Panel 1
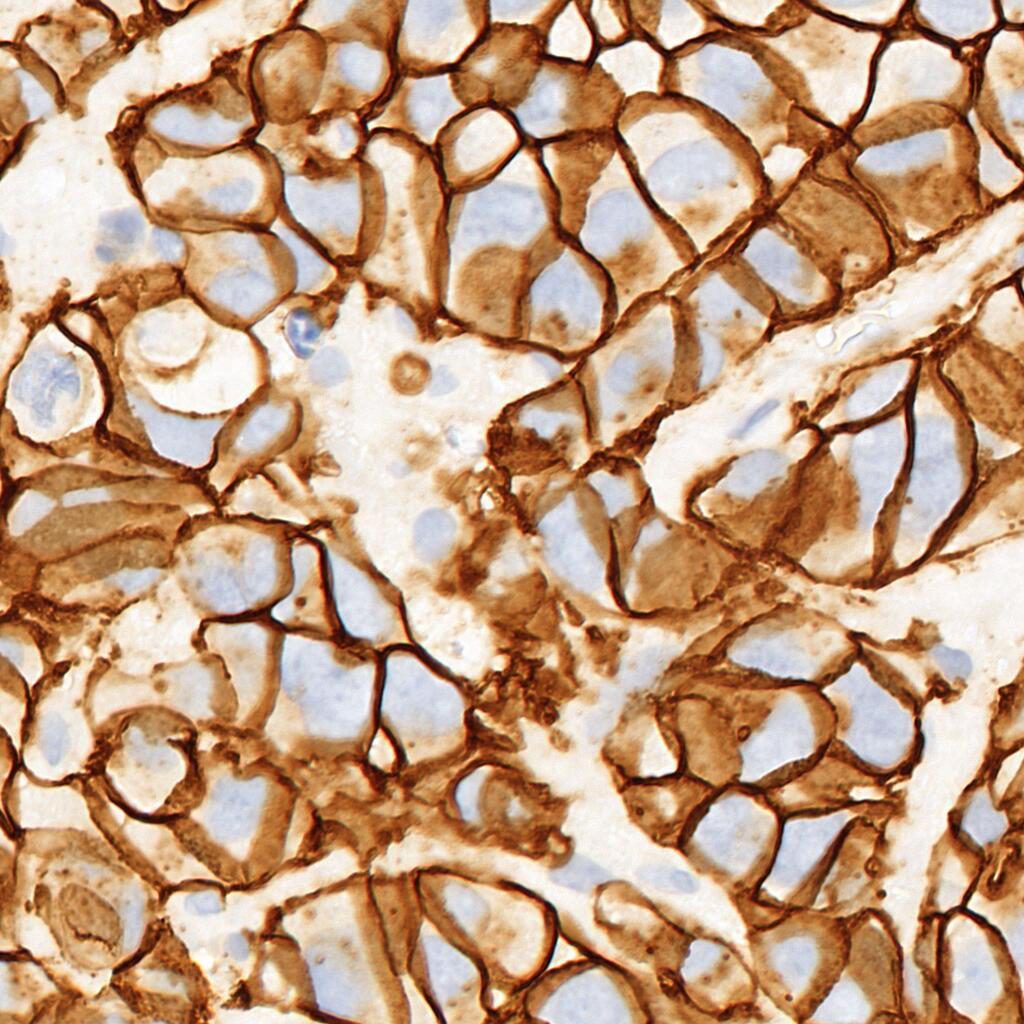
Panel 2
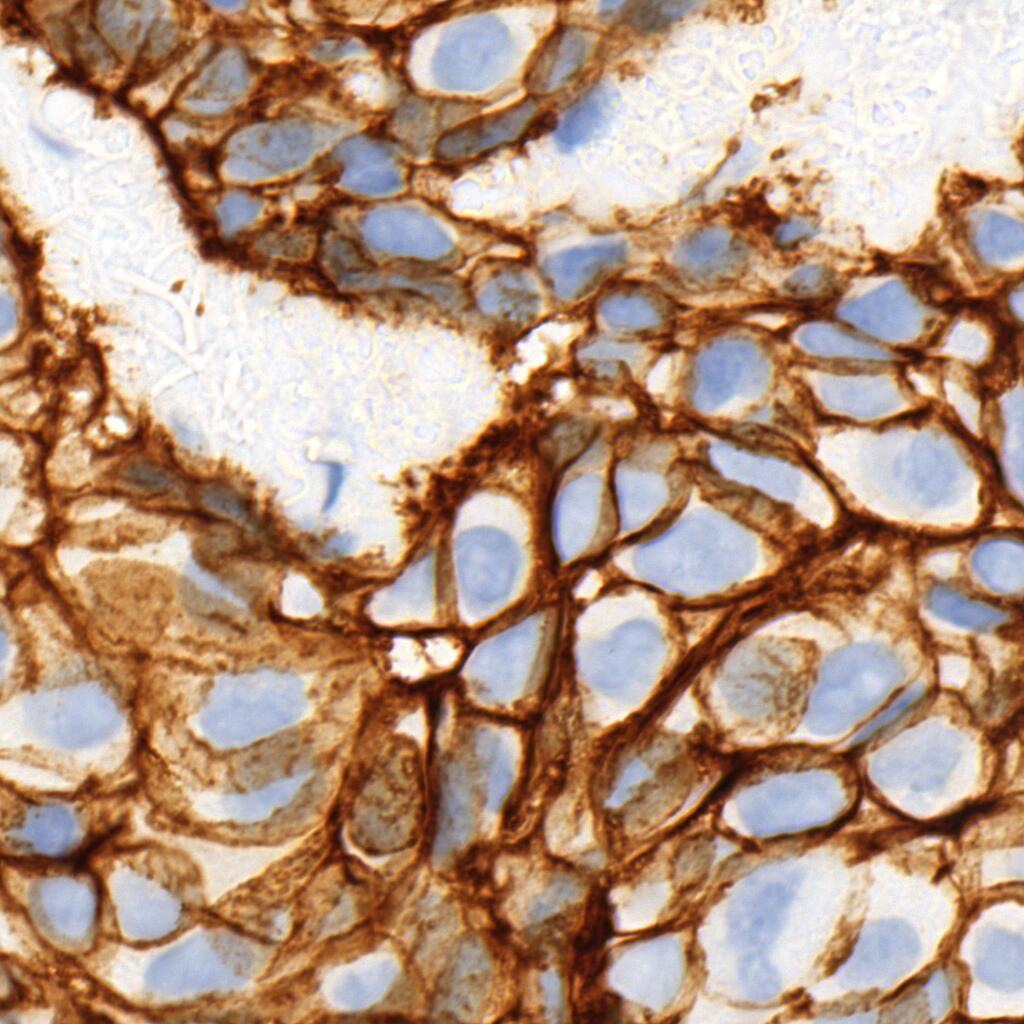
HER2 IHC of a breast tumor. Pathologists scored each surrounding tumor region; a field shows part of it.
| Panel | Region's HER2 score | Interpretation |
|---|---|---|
| 1 | 3+ | positive |
| 2 | 3+ | positive |